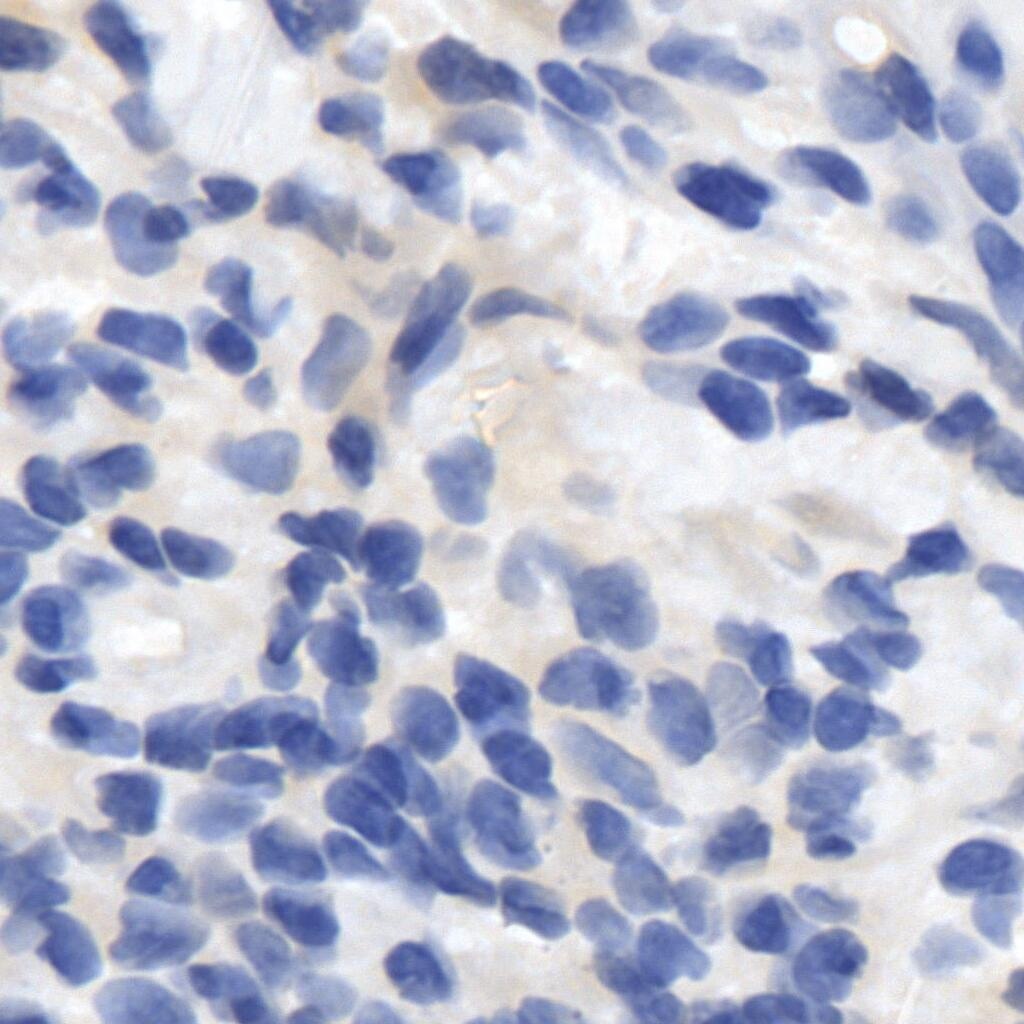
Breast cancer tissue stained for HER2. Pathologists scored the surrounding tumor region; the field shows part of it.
Region's HER2 IHC score: 0, negative. A patient's HER2 score is read over the whole tumor, not one field.